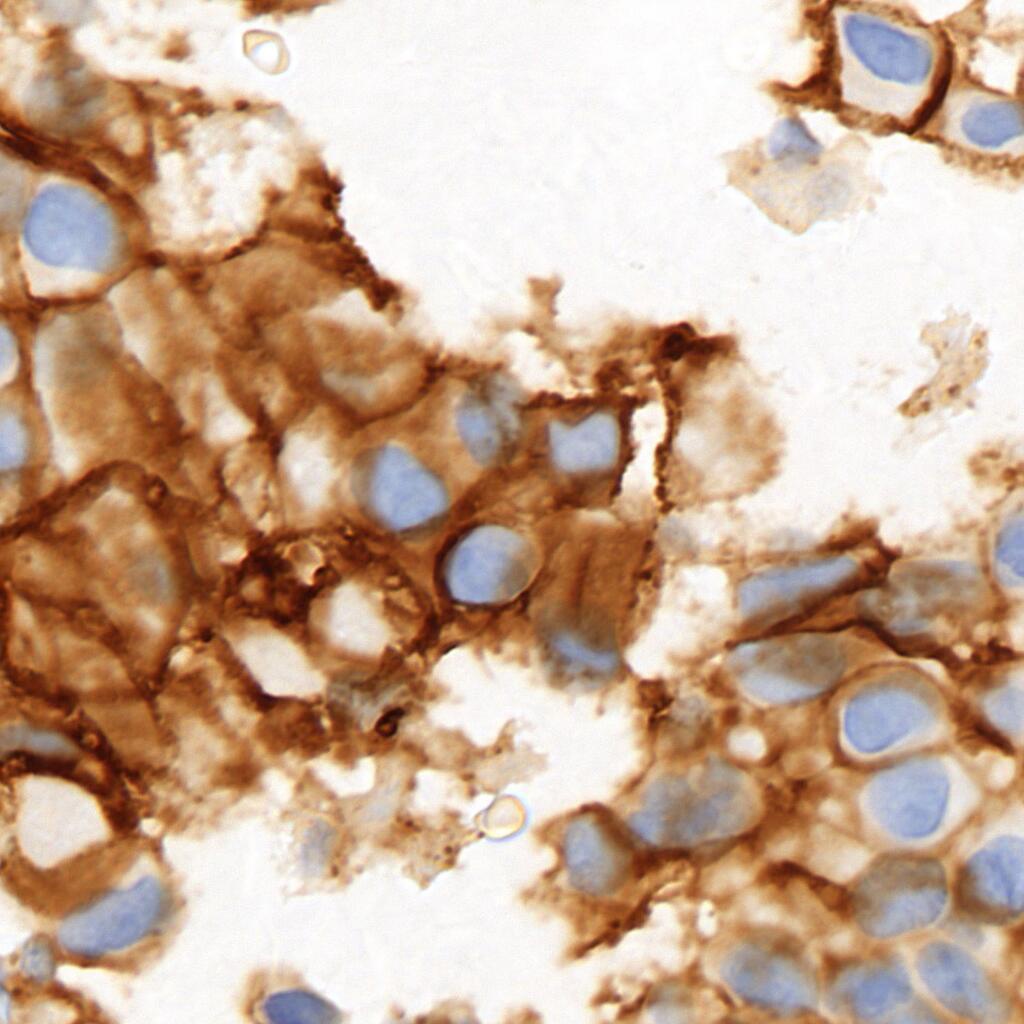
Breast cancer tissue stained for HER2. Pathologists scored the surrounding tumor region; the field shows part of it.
HER2 score of the region: 3+
Interpretation: positive